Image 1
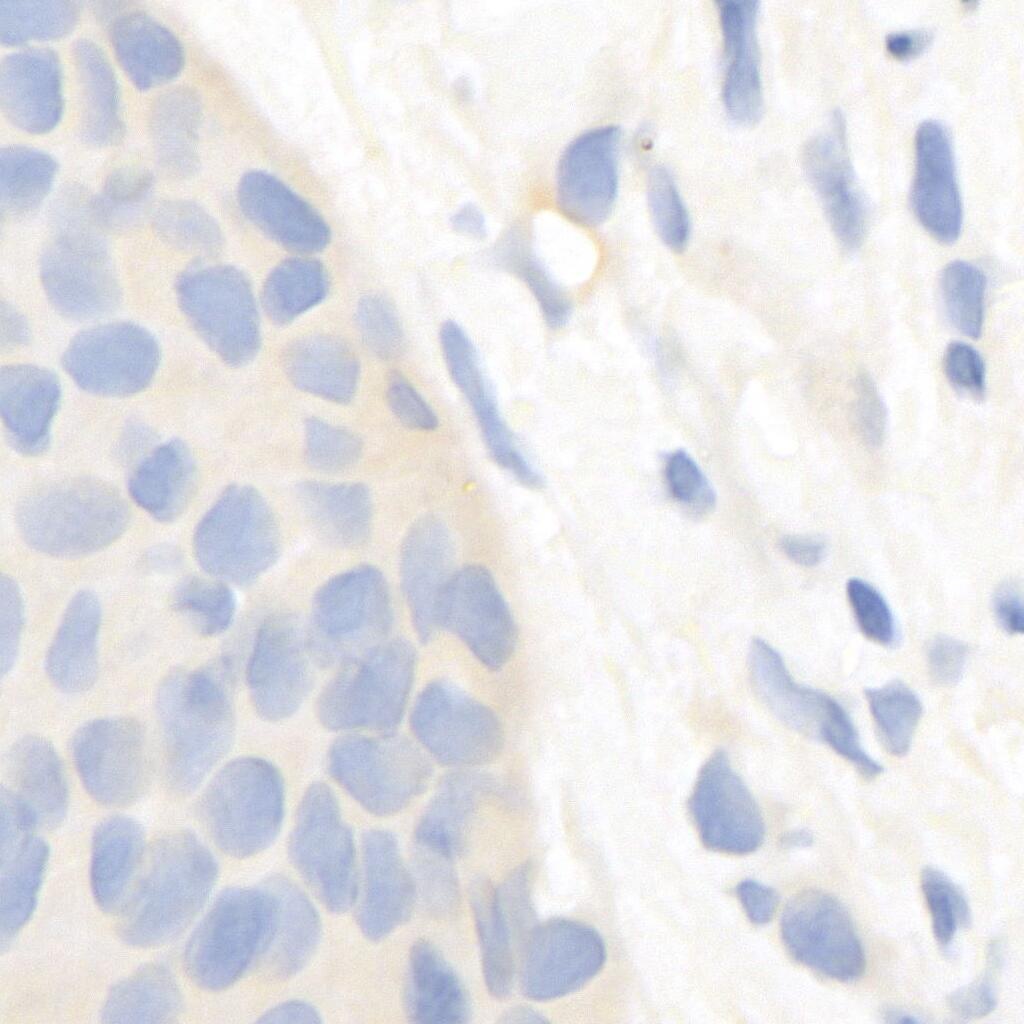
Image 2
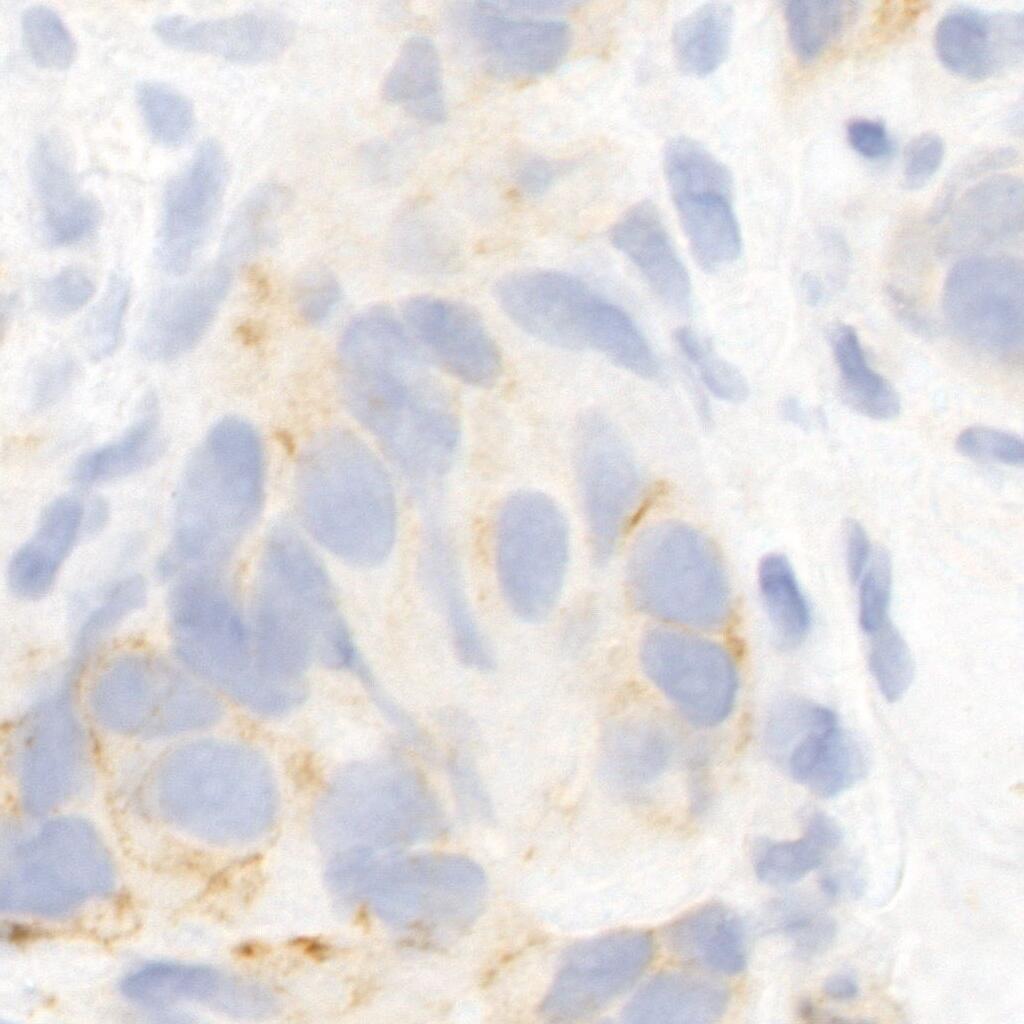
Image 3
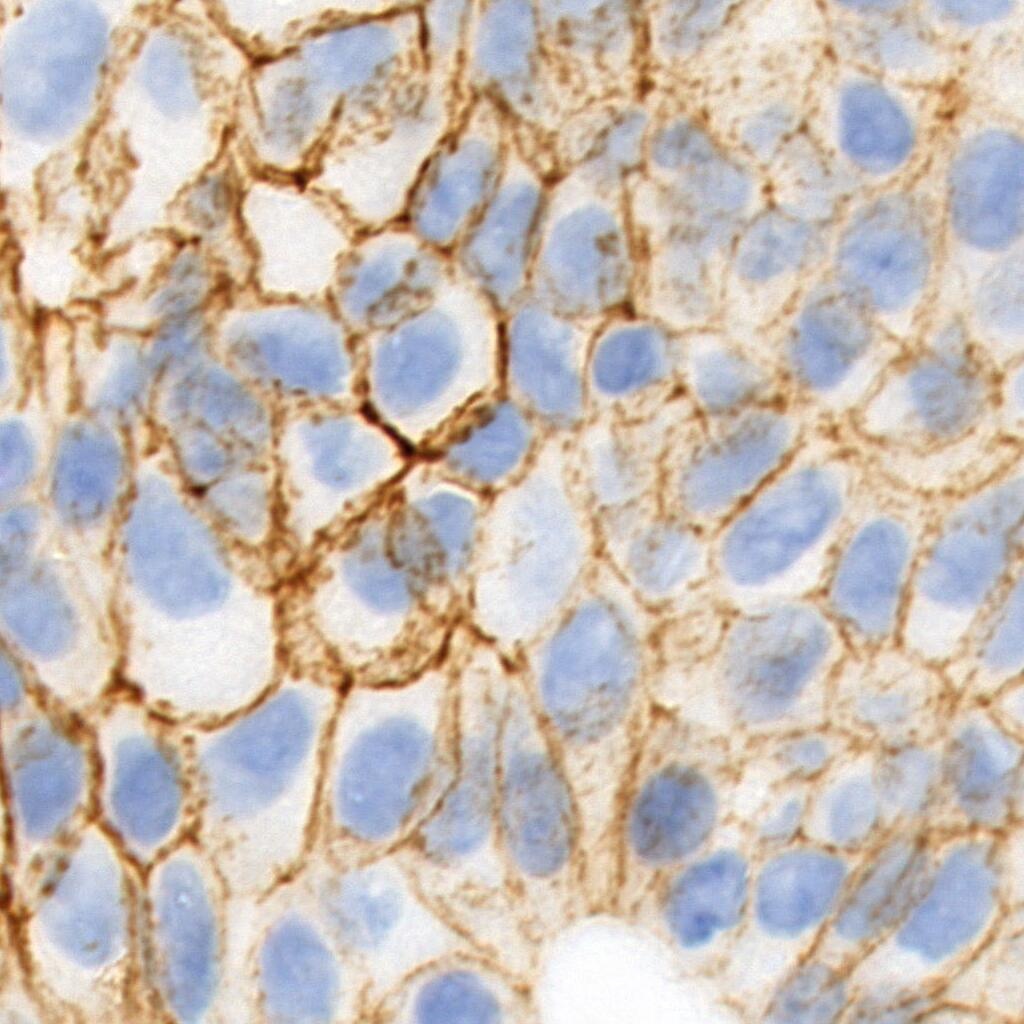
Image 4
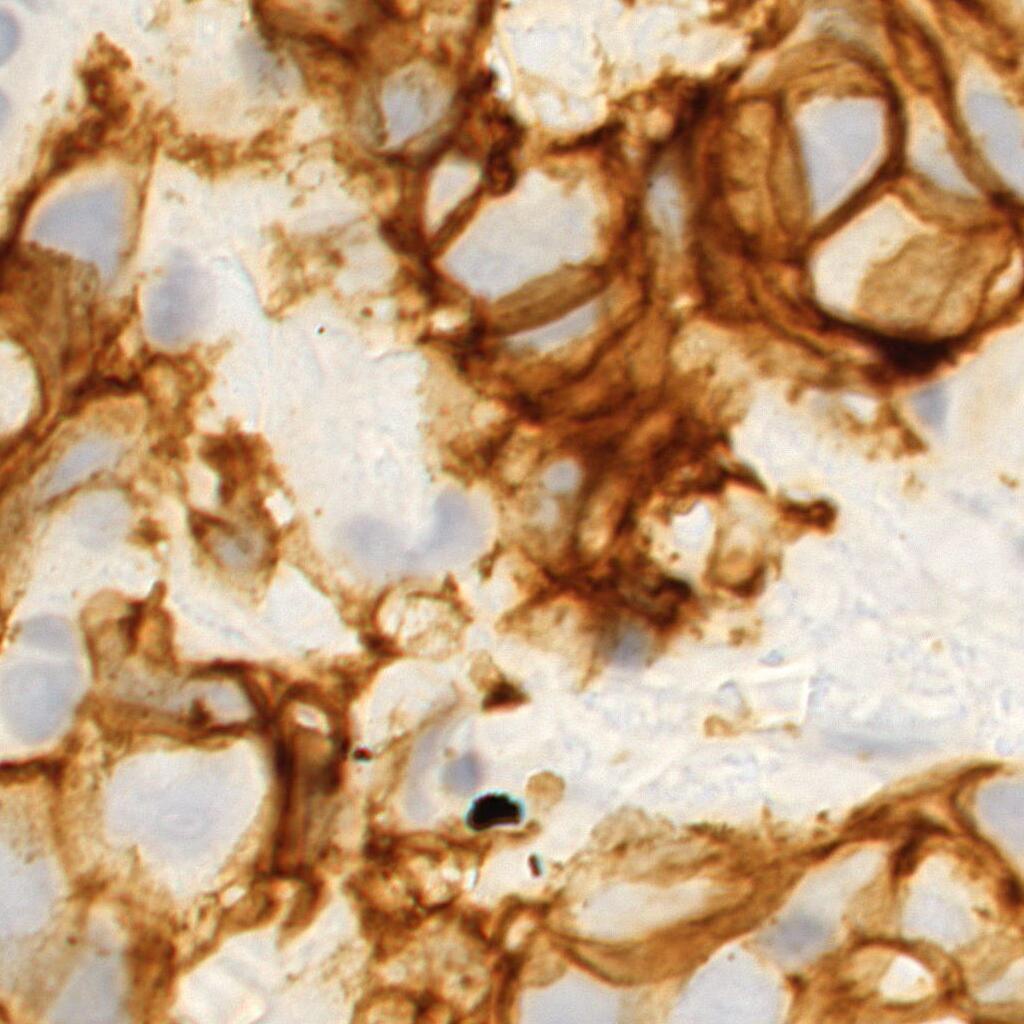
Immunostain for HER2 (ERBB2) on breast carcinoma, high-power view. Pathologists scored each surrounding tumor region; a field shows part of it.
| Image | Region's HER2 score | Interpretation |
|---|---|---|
| 1 | 0 | negative |
| 2 | 1+ | negative |
| 3 | 2+ | equivocal |
| 4 | 3+ | positive |